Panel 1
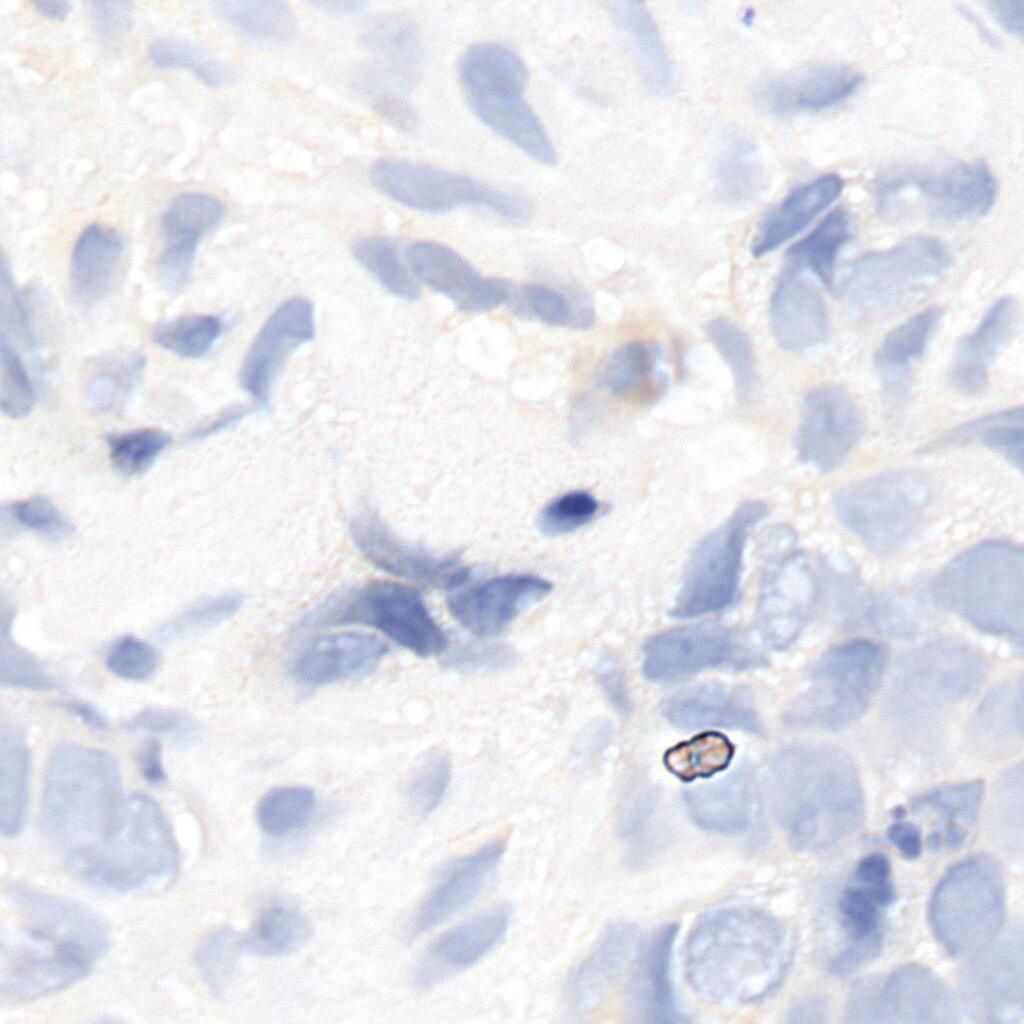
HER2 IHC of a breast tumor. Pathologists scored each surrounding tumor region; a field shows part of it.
{"region_her2_score": "0", "interpretation": "negative"}
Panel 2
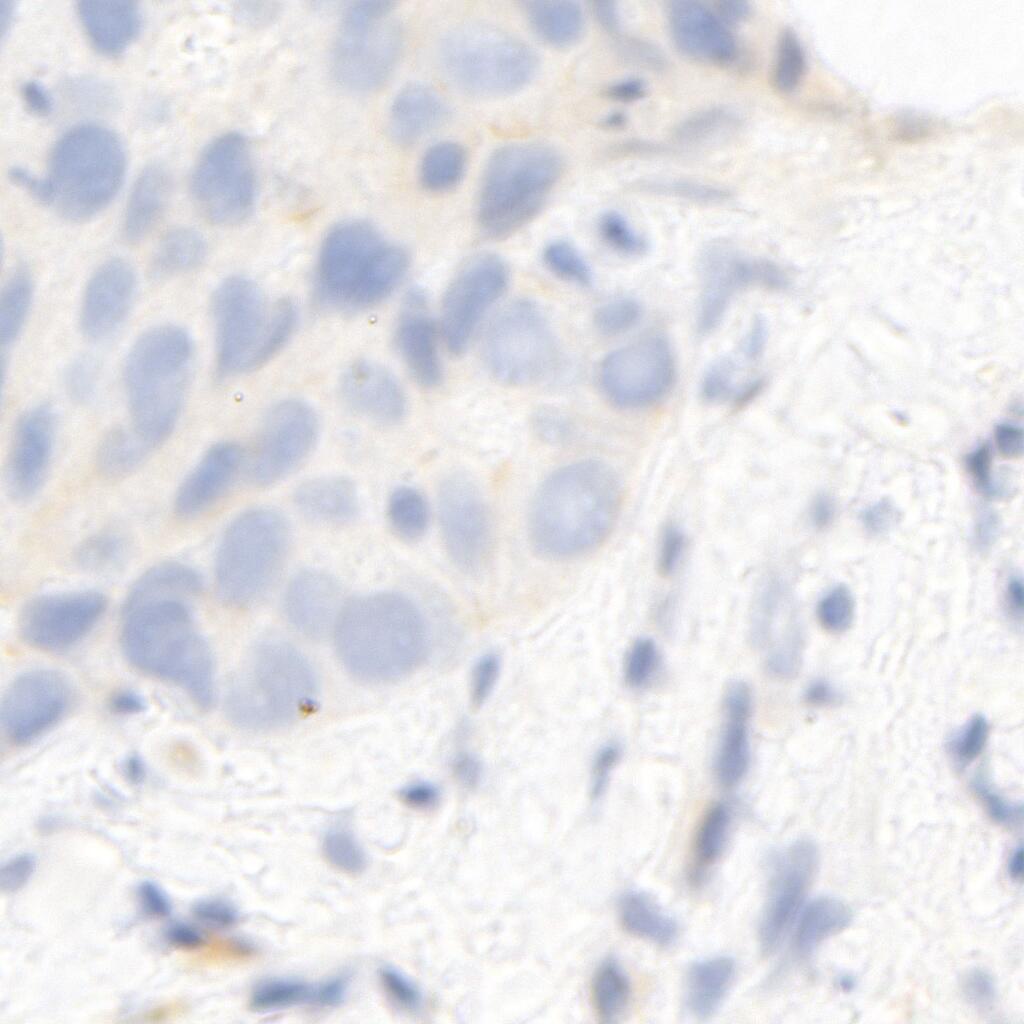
{"region_her2_ihc_score": "0", "interpretation": "negative"}
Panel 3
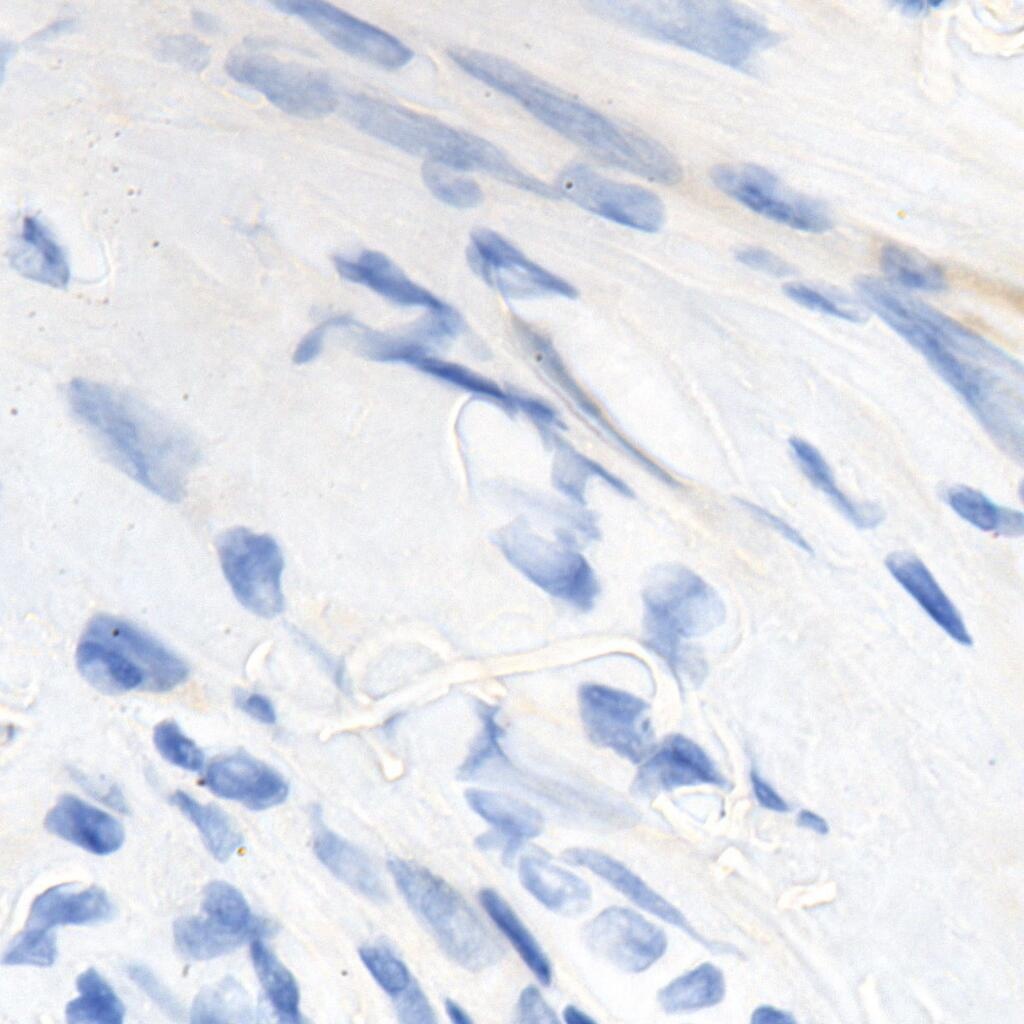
{"region_her2_ihc_score": "0", "interpretation": "negative"}
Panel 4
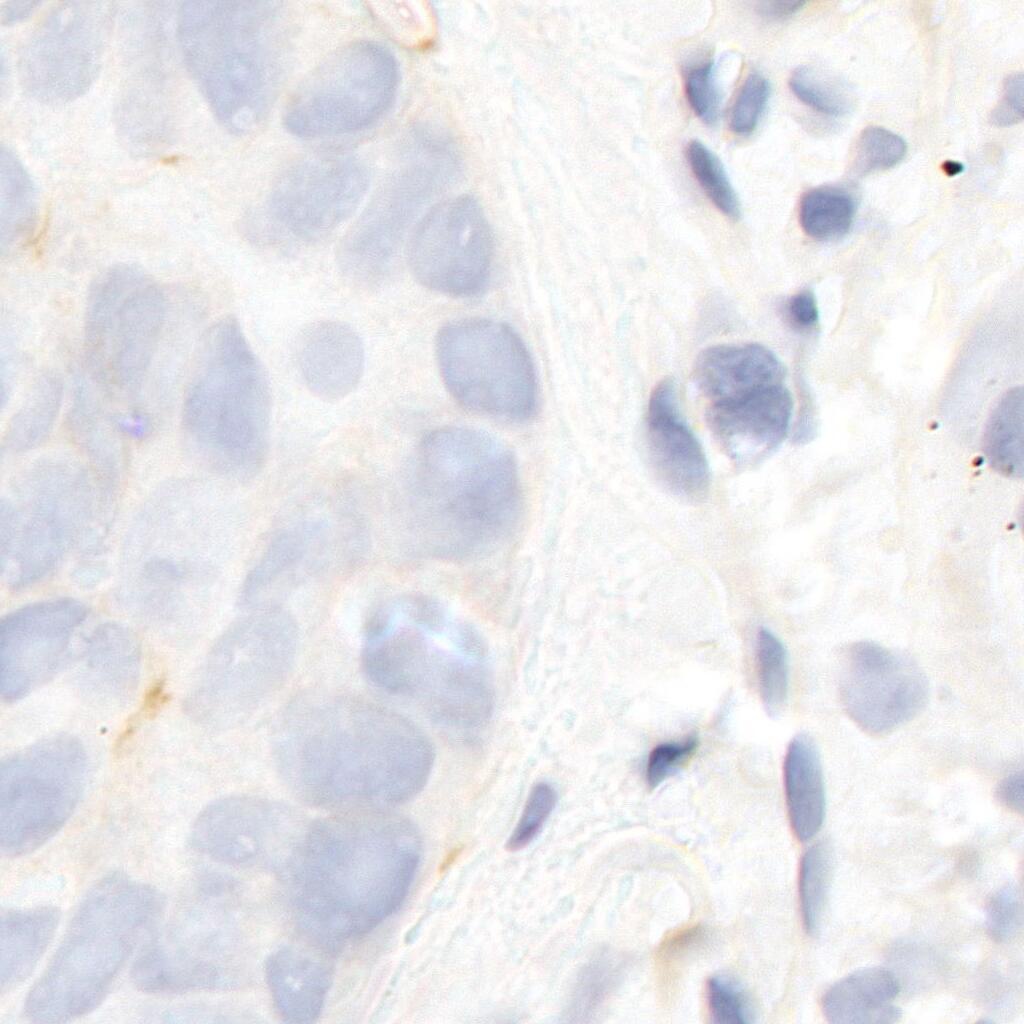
{"region_her2_ihc_score": "0", "interpretation": "negative"}